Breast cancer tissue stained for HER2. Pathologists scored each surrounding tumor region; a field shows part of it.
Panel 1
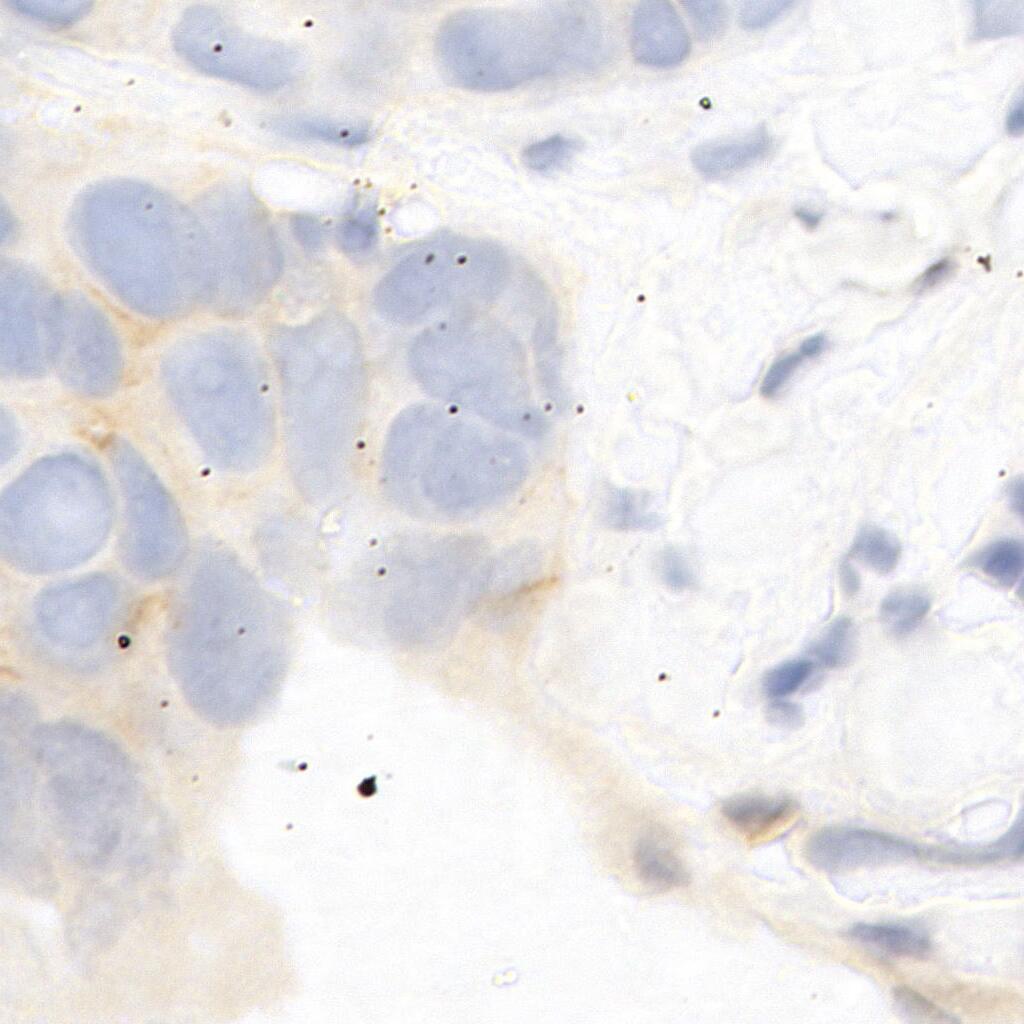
{"region_her2_ihc_score": "0", "interpretation": "negative"}
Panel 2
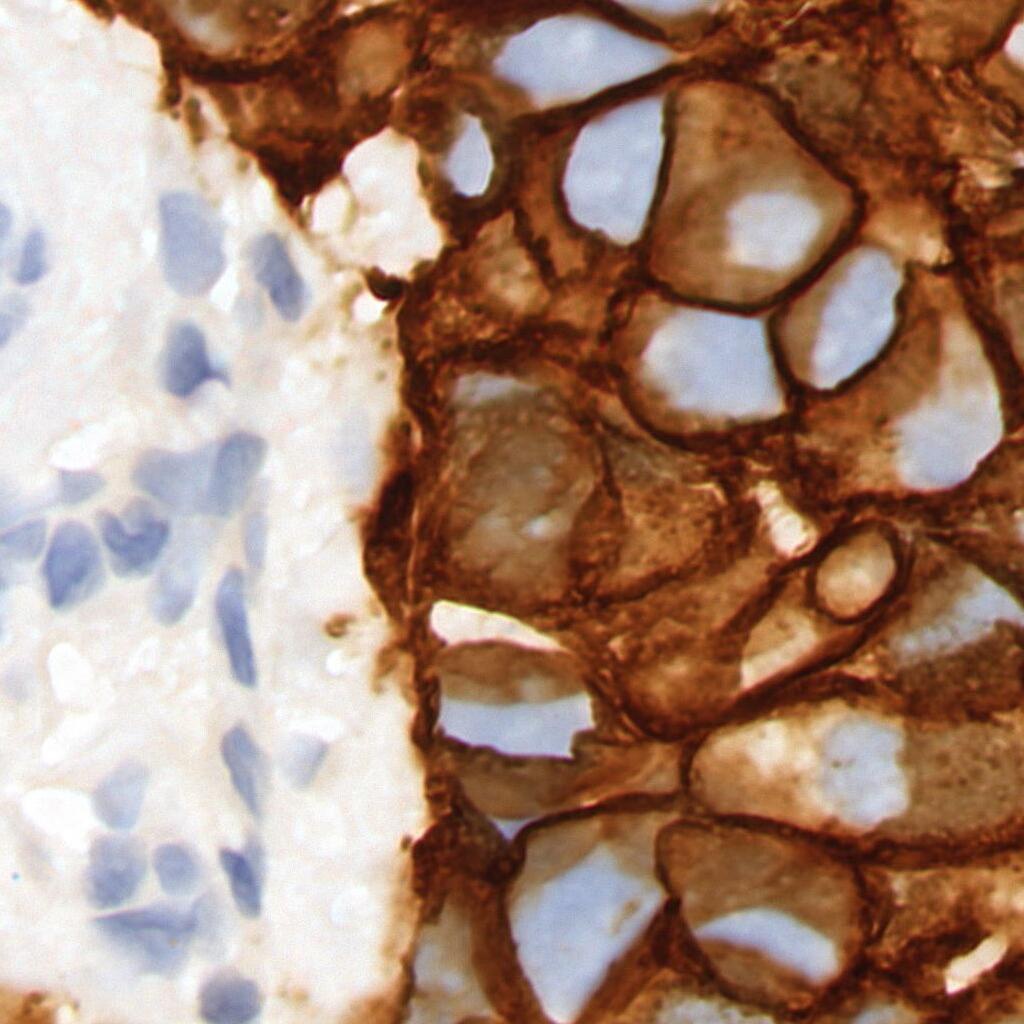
{"region_her2_ihc_score": "3+", "interpretation": "positive"}
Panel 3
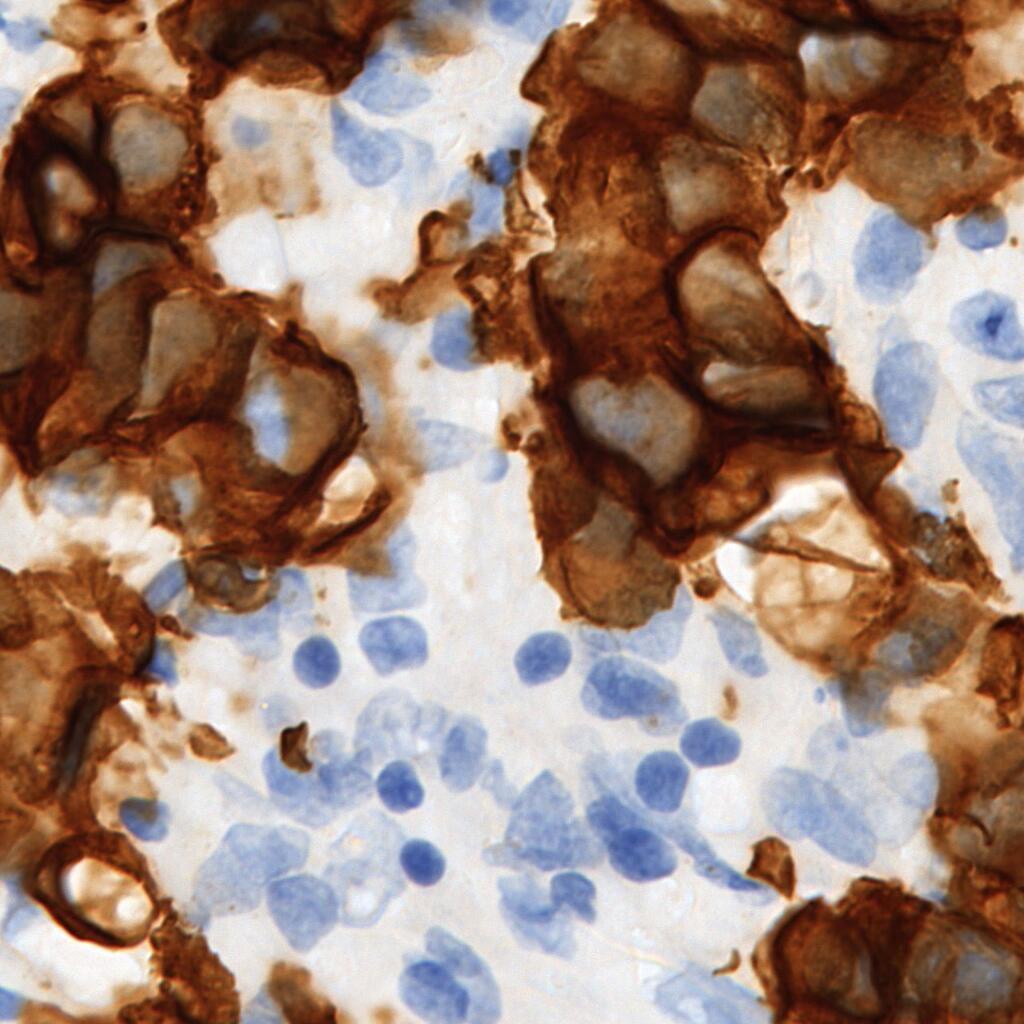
{"region_her2_score": "3+", "interpretation": "positive"}